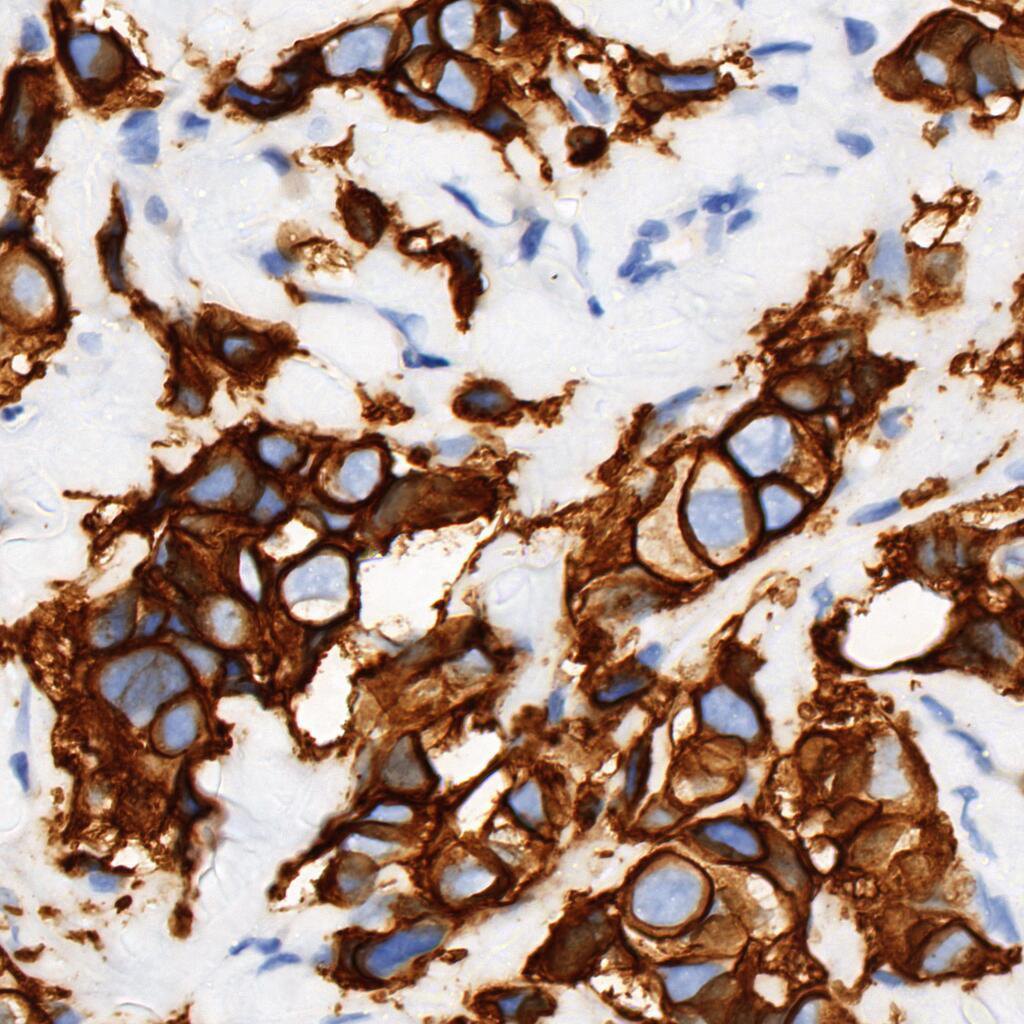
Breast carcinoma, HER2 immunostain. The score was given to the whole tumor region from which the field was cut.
Region's HER2 IHC score: 3+
Interpretation: positive